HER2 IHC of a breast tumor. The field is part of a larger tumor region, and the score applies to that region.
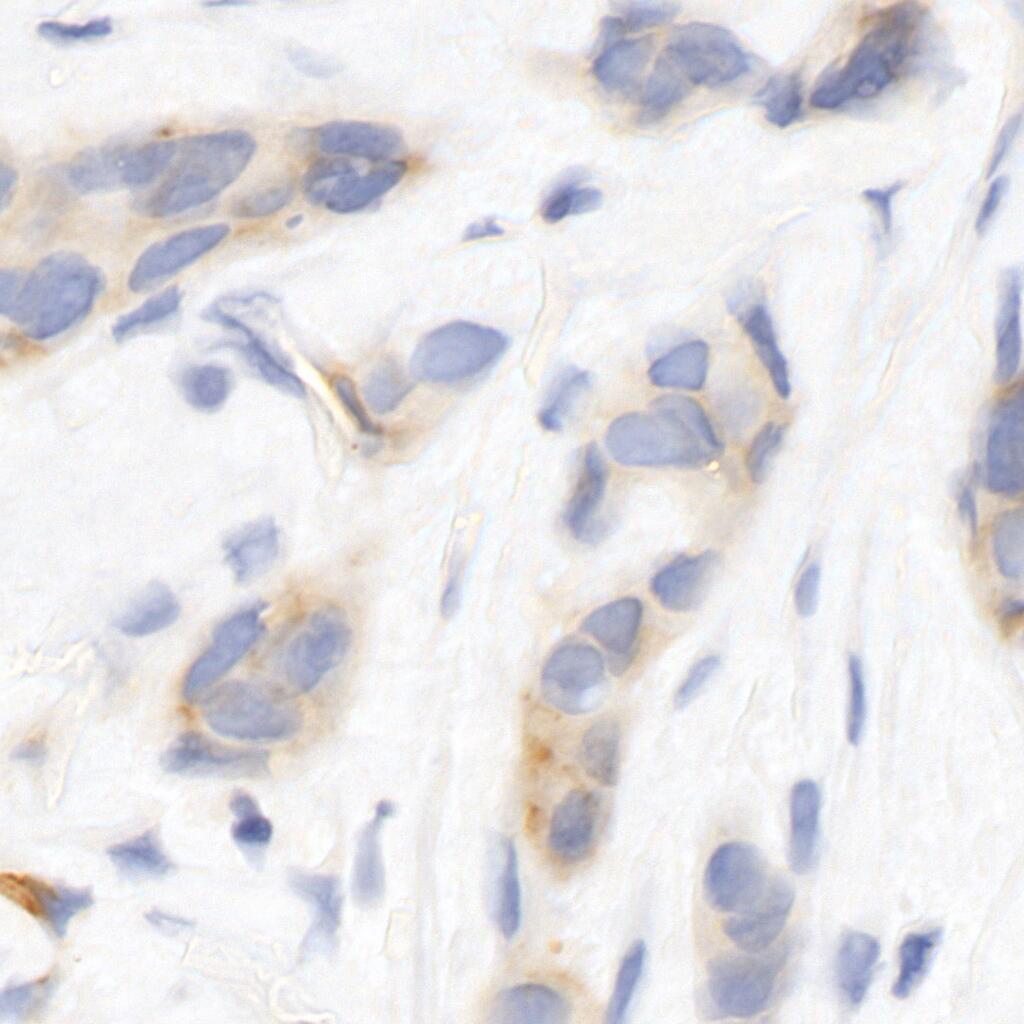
HER2 score of the region: 1+
Interpretation: negative